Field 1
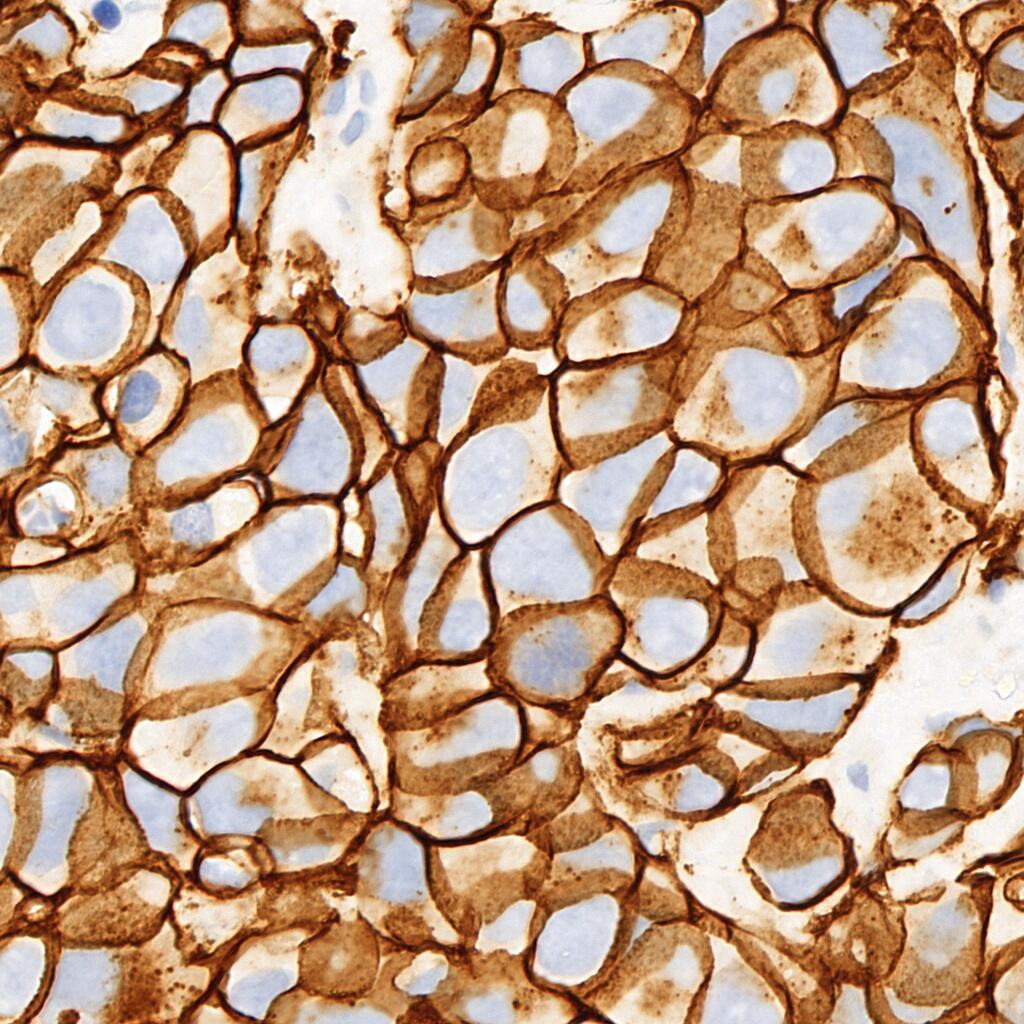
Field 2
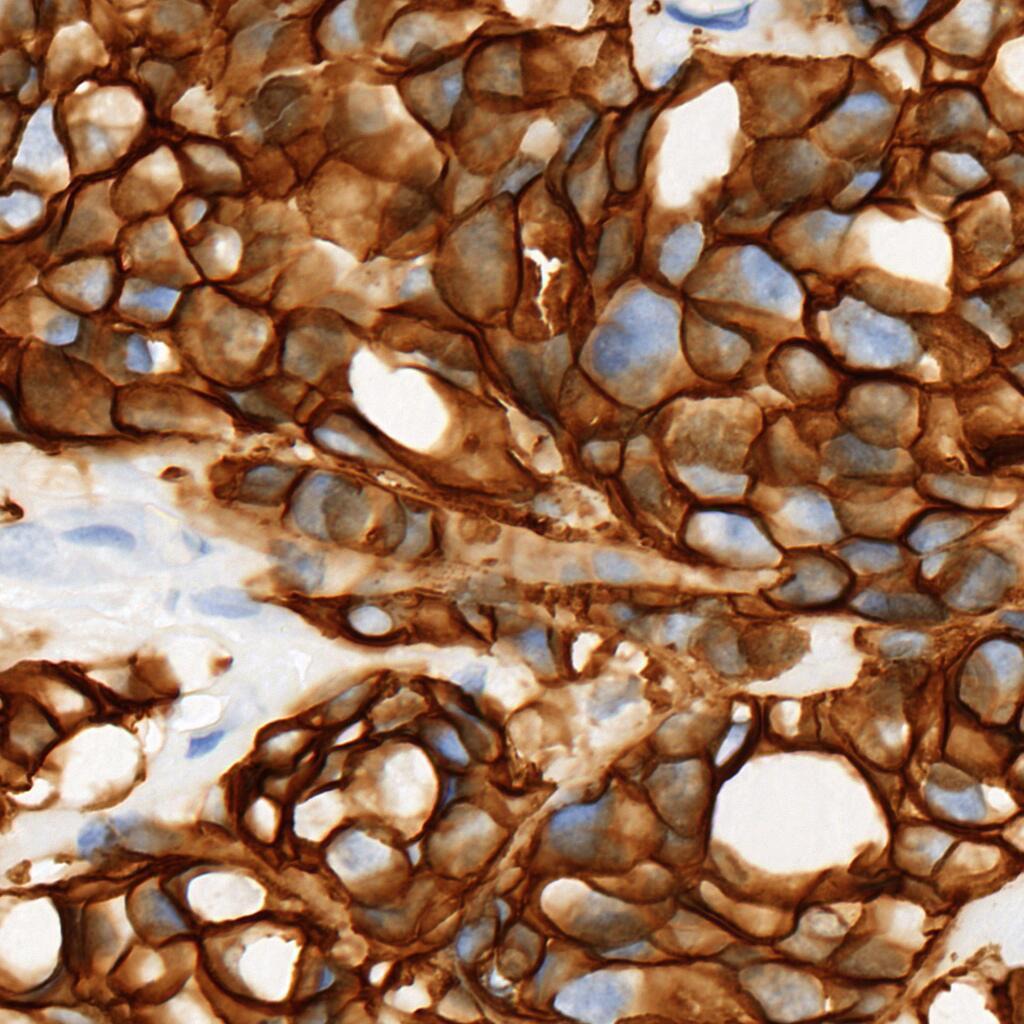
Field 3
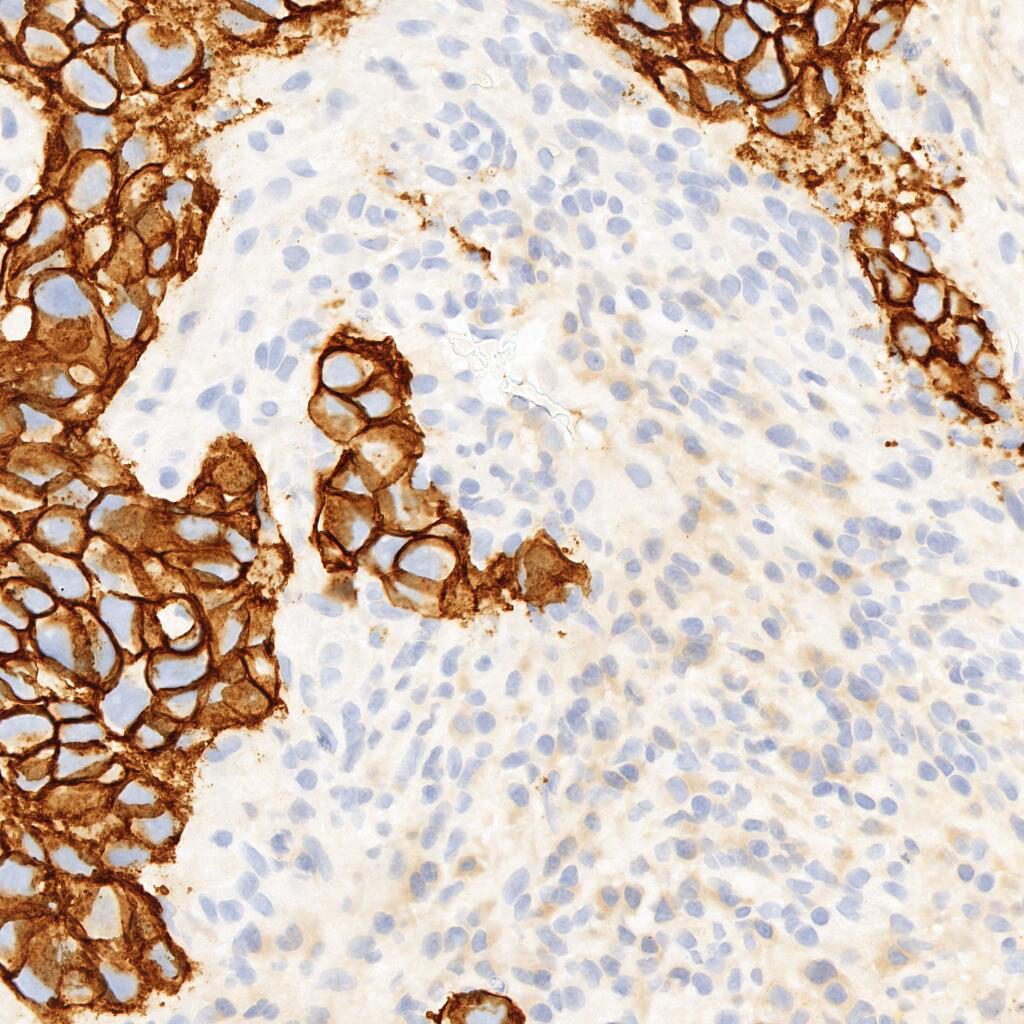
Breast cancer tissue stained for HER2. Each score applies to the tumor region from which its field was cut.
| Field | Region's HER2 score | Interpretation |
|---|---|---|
| 1 | 3+ | positive |
| 2 | 3+ | positive |
| 3 | 3+ | positive |